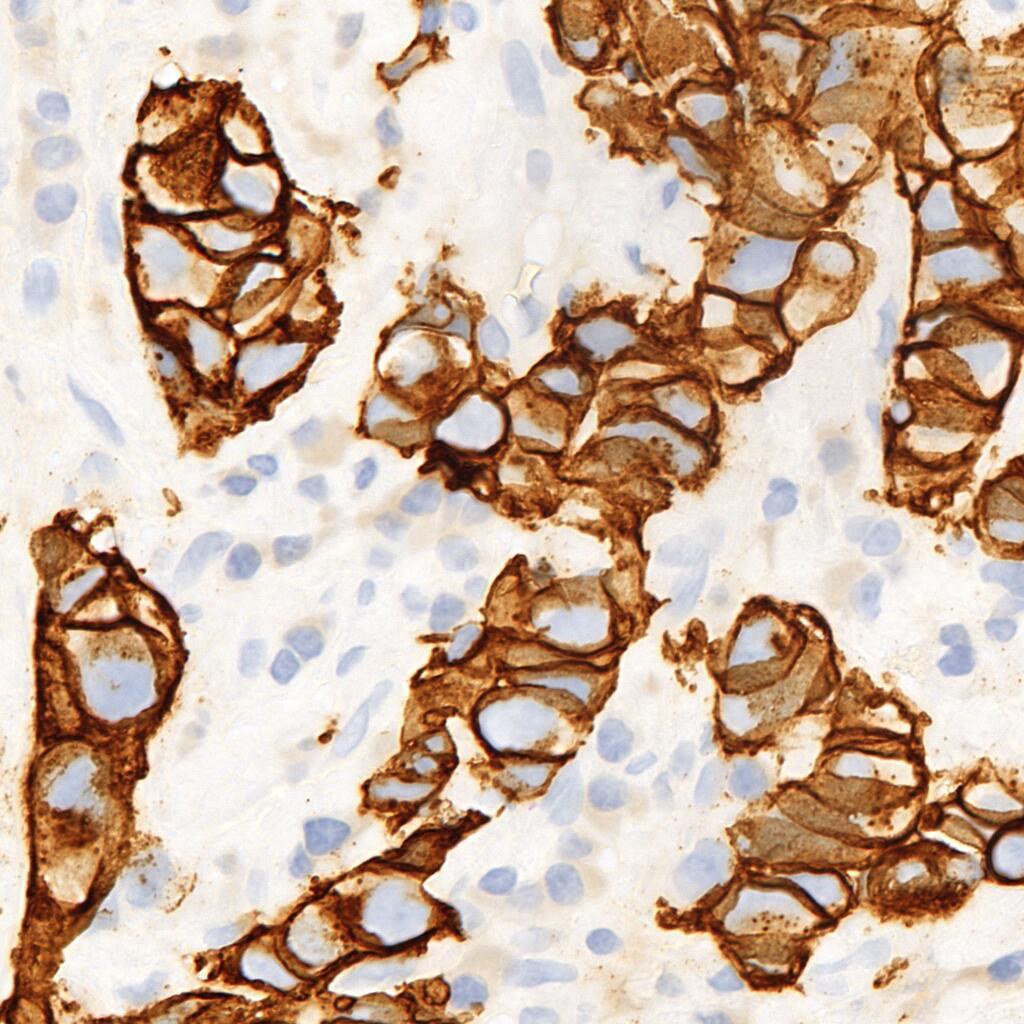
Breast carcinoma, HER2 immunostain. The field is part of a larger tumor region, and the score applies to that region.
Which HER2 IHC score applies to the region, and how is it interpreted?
The region is positive for HER2 by immunohistochemistry (score 3+).